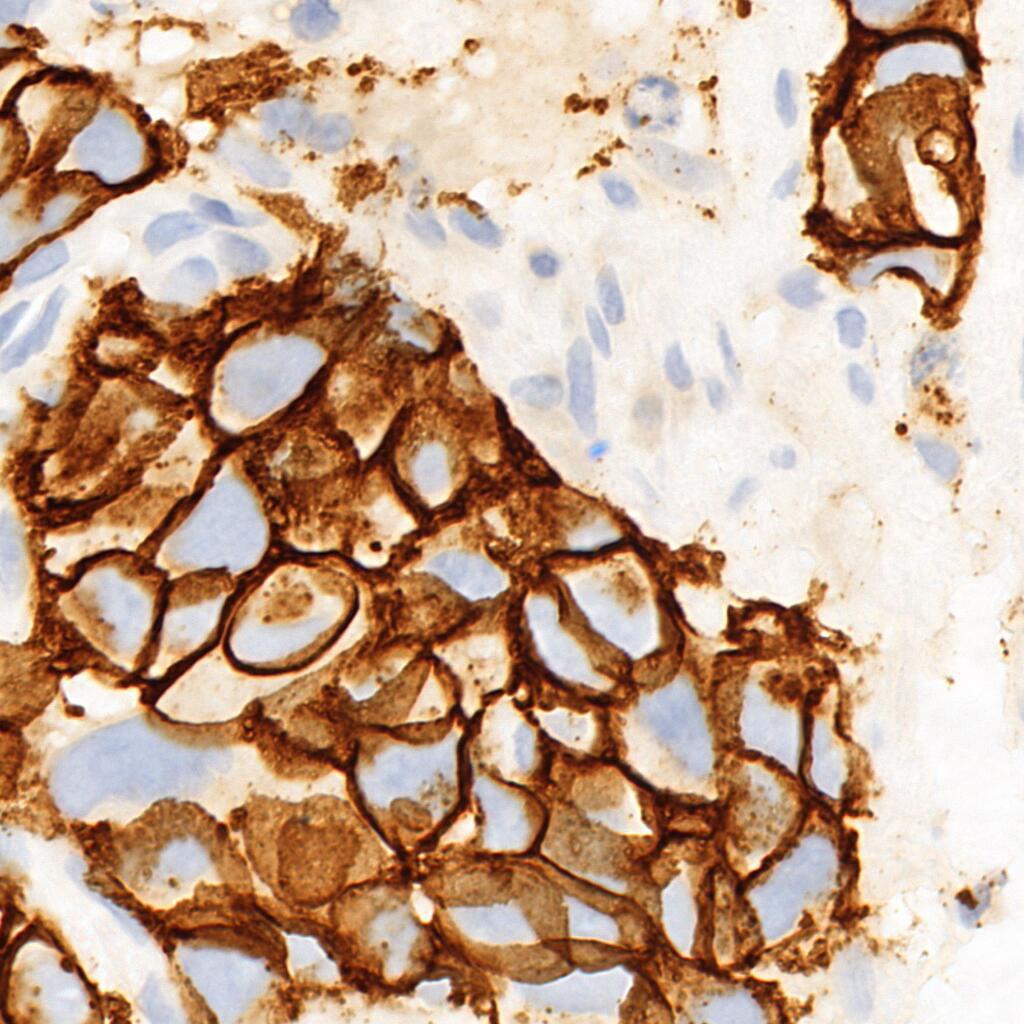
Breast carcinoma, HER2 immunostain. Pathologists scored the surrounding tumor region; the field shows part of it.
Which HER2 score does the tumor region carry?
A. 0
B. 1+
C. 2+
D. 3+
D. 3+